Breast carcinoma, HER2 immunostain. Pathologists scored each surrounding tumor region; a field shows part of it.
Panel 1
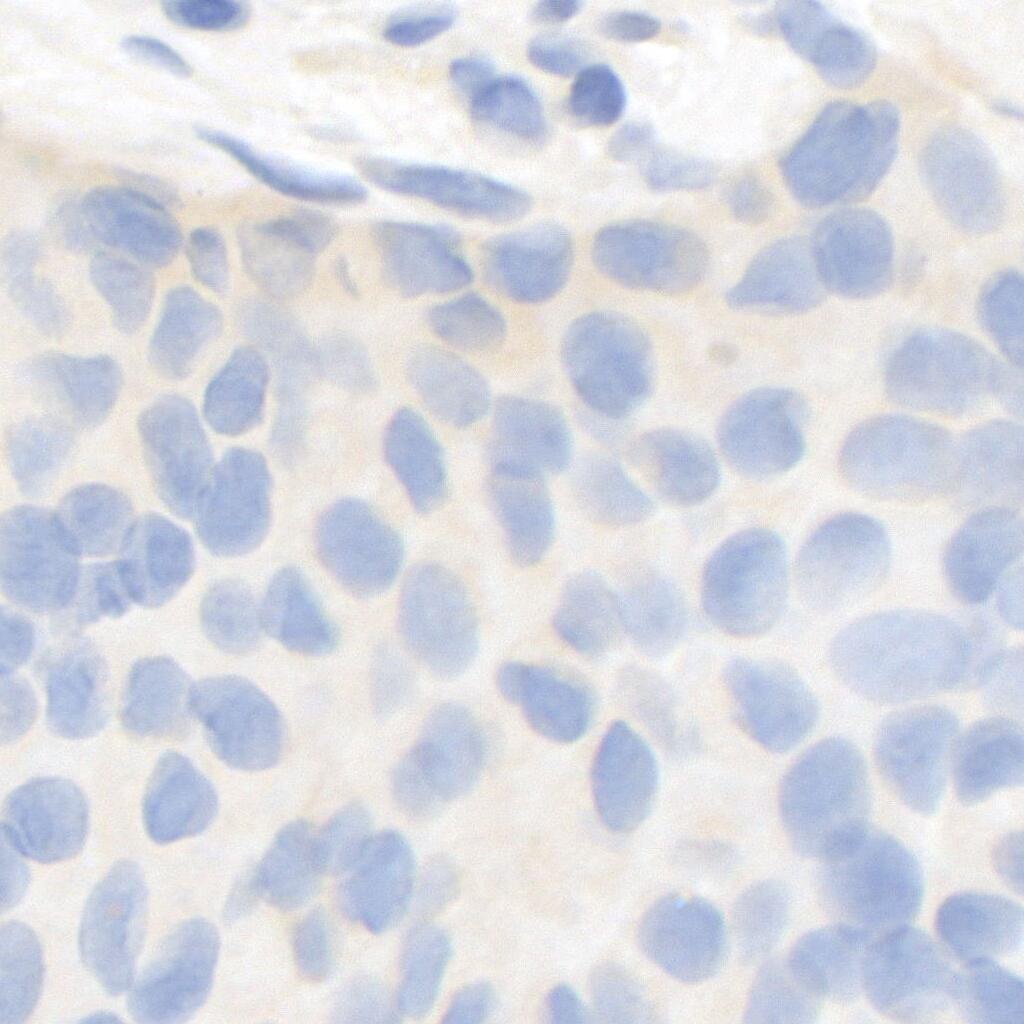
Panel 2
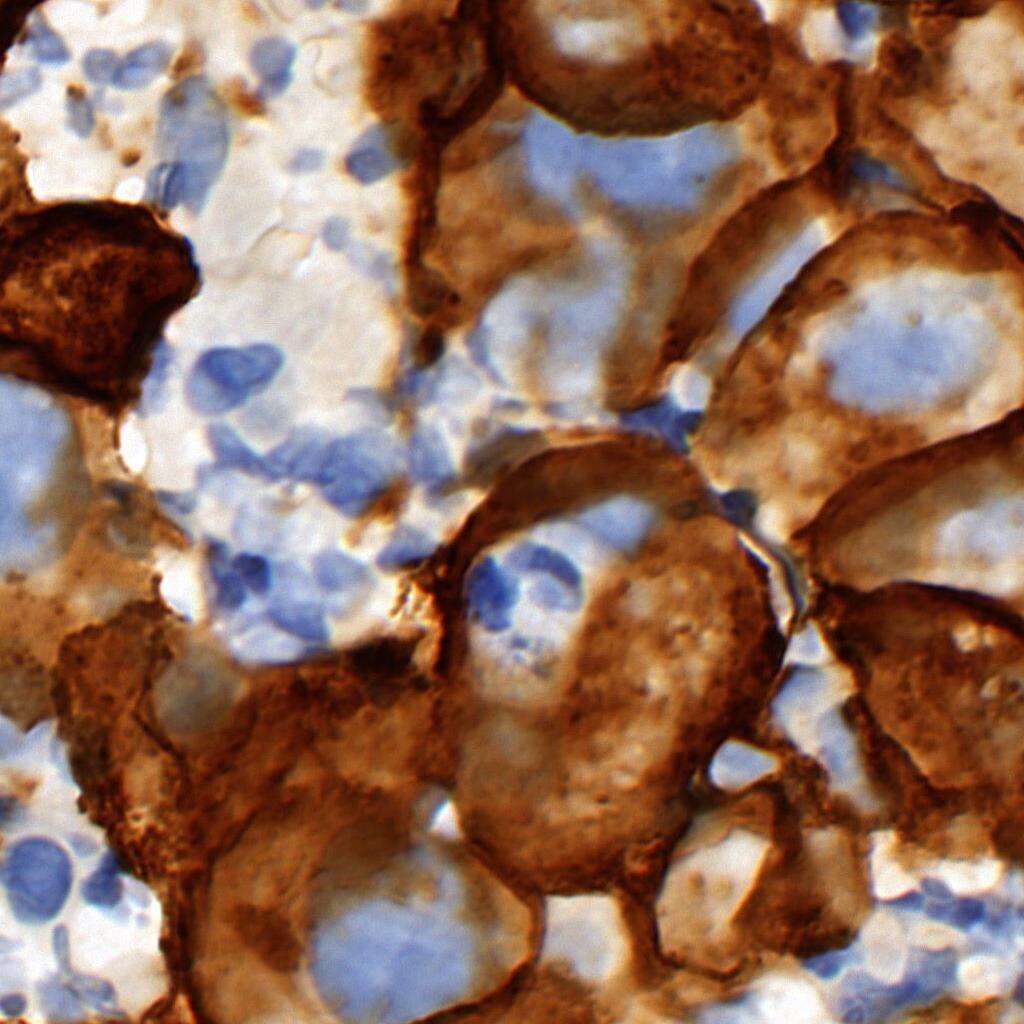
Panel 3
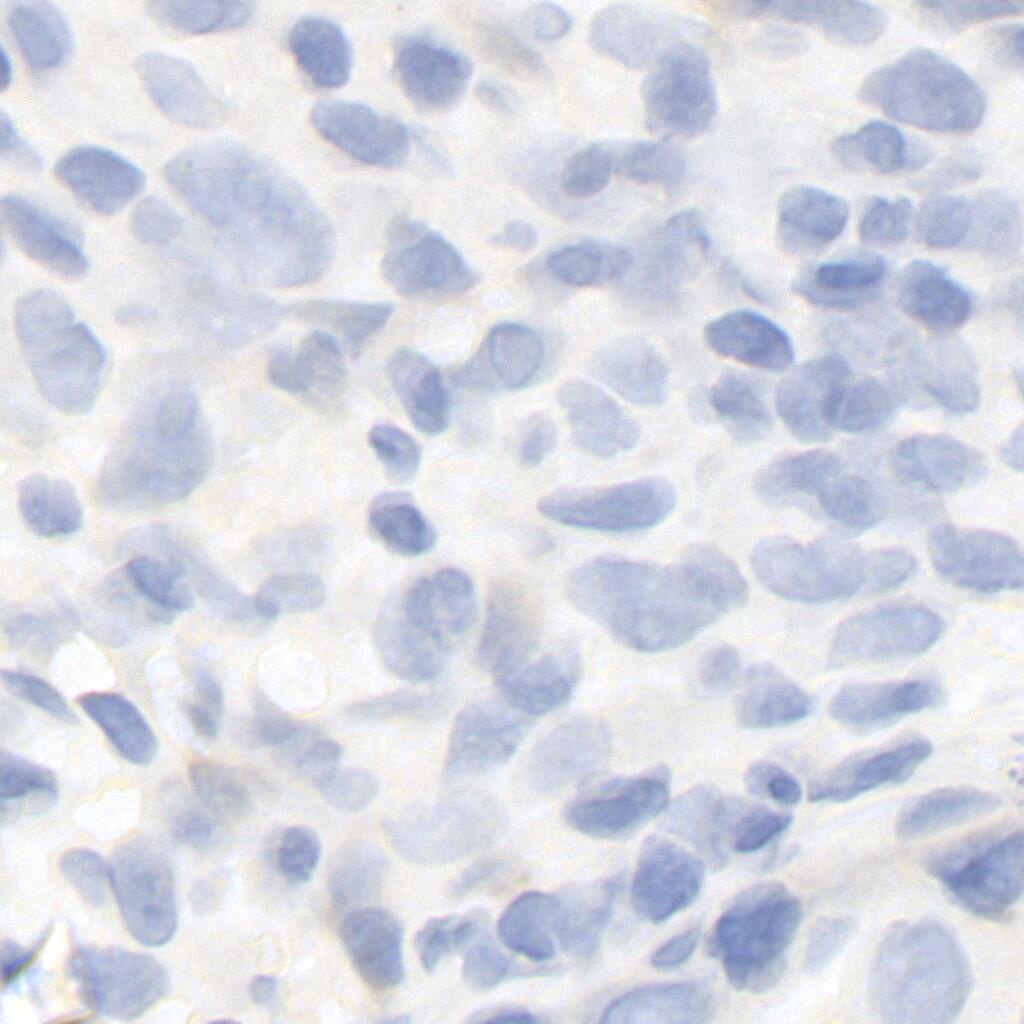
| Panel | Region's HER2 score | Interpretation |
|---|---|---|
| 1 | 0 | negative |
| 2 | 3+ | positive |
| 3 | 0 | negative |